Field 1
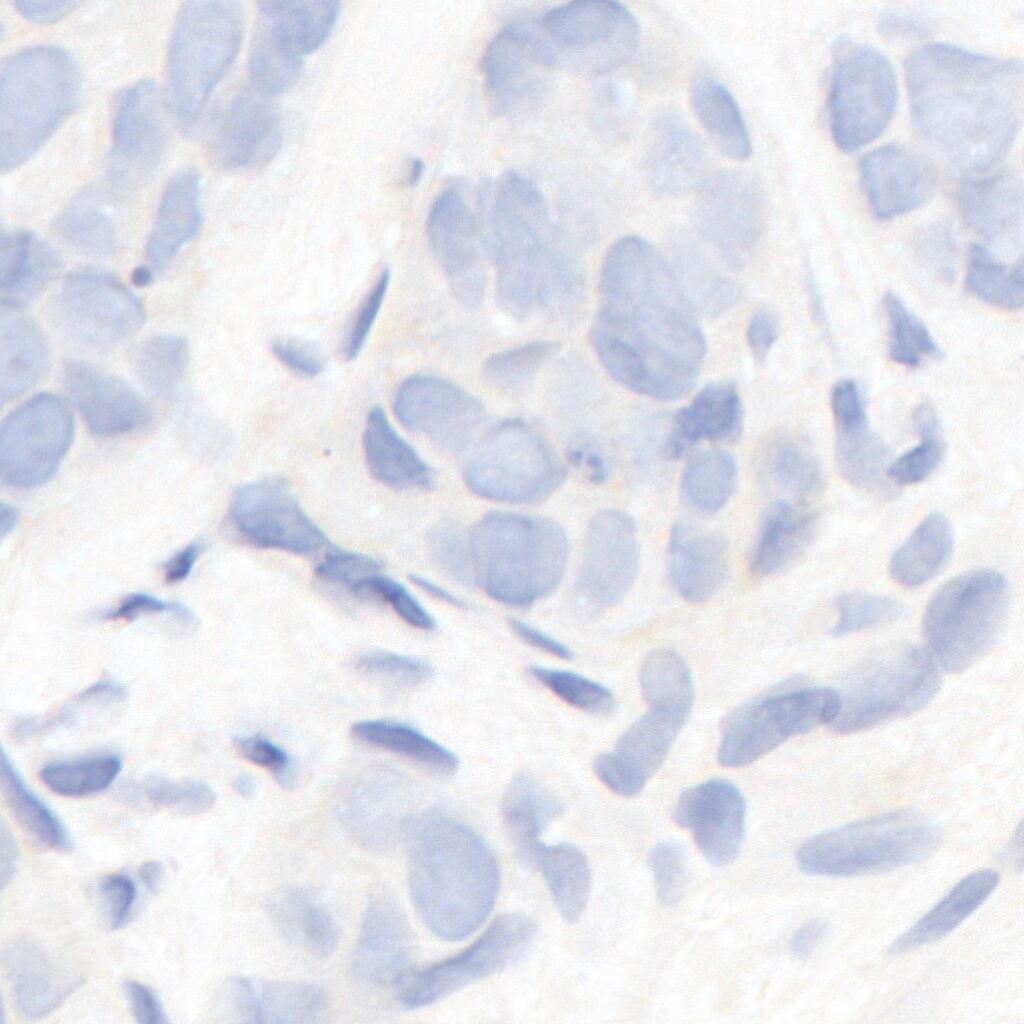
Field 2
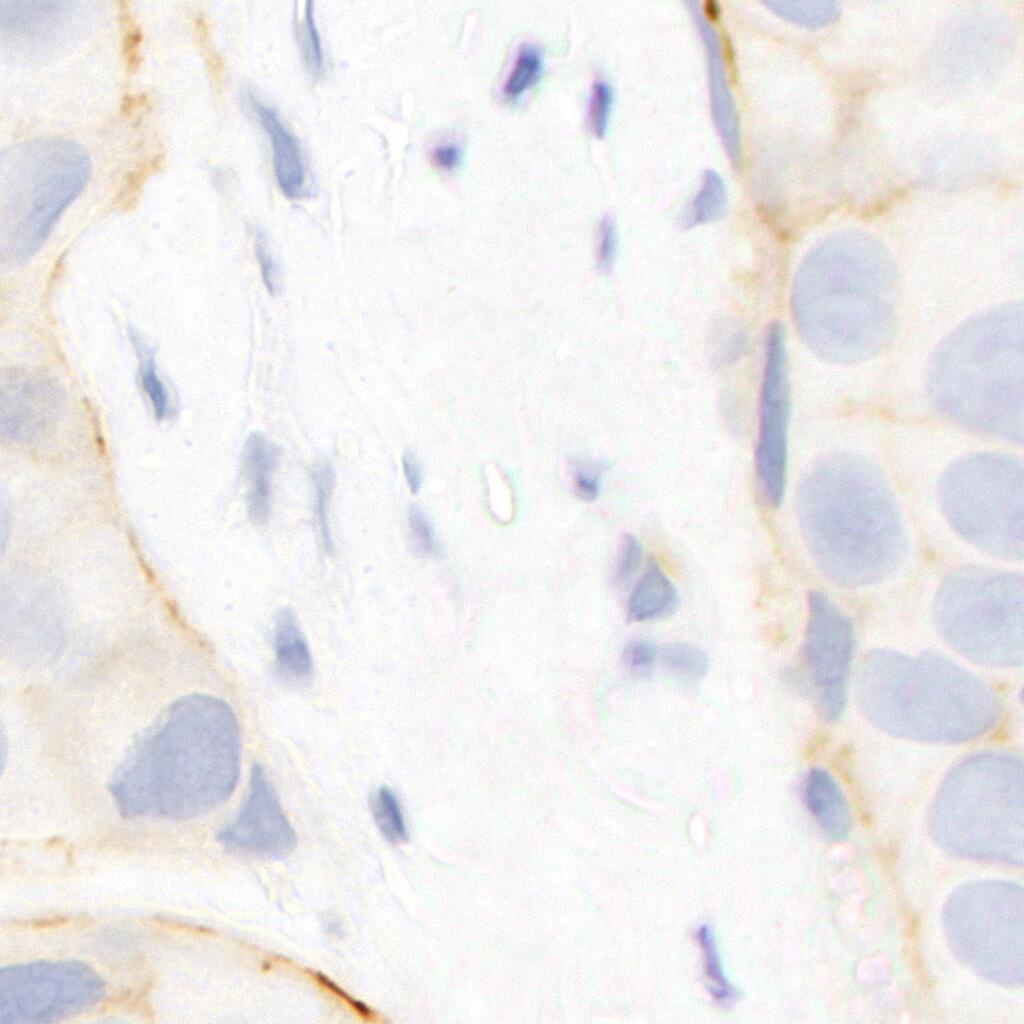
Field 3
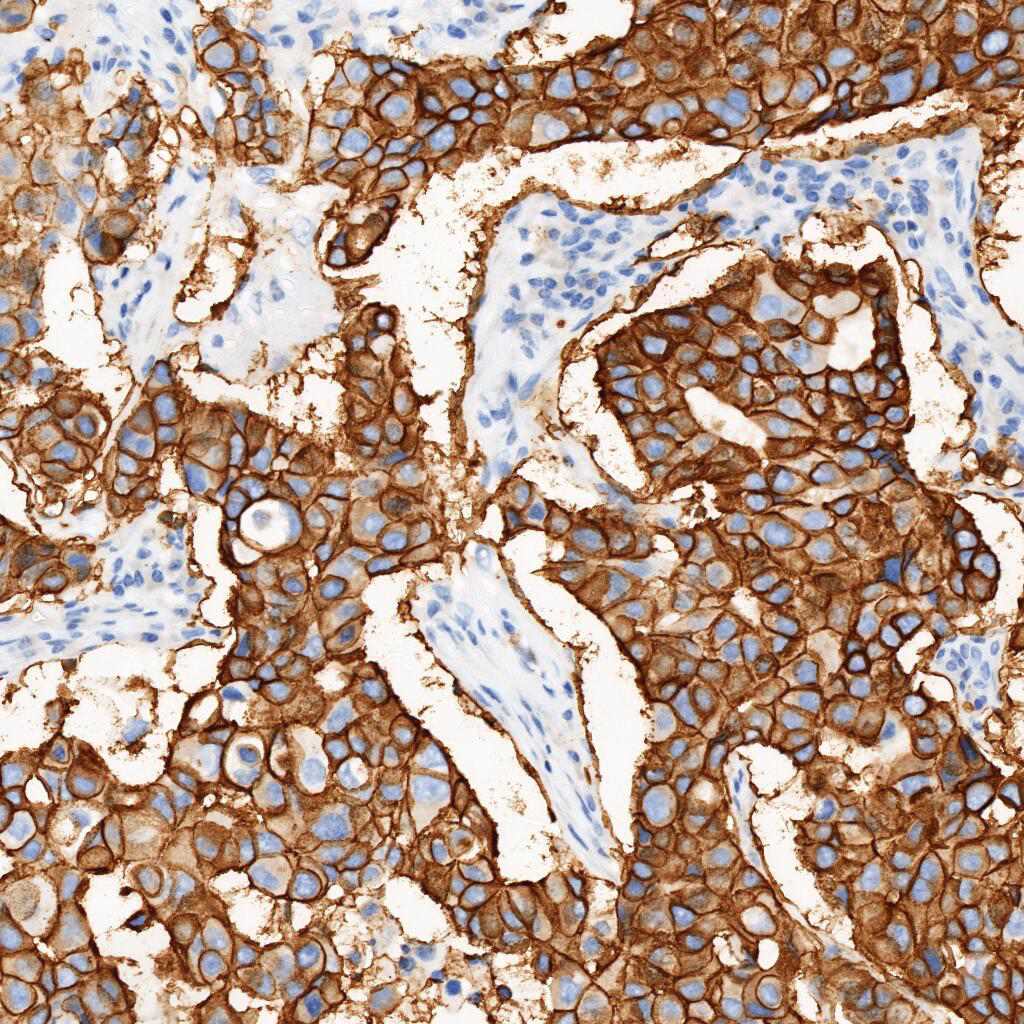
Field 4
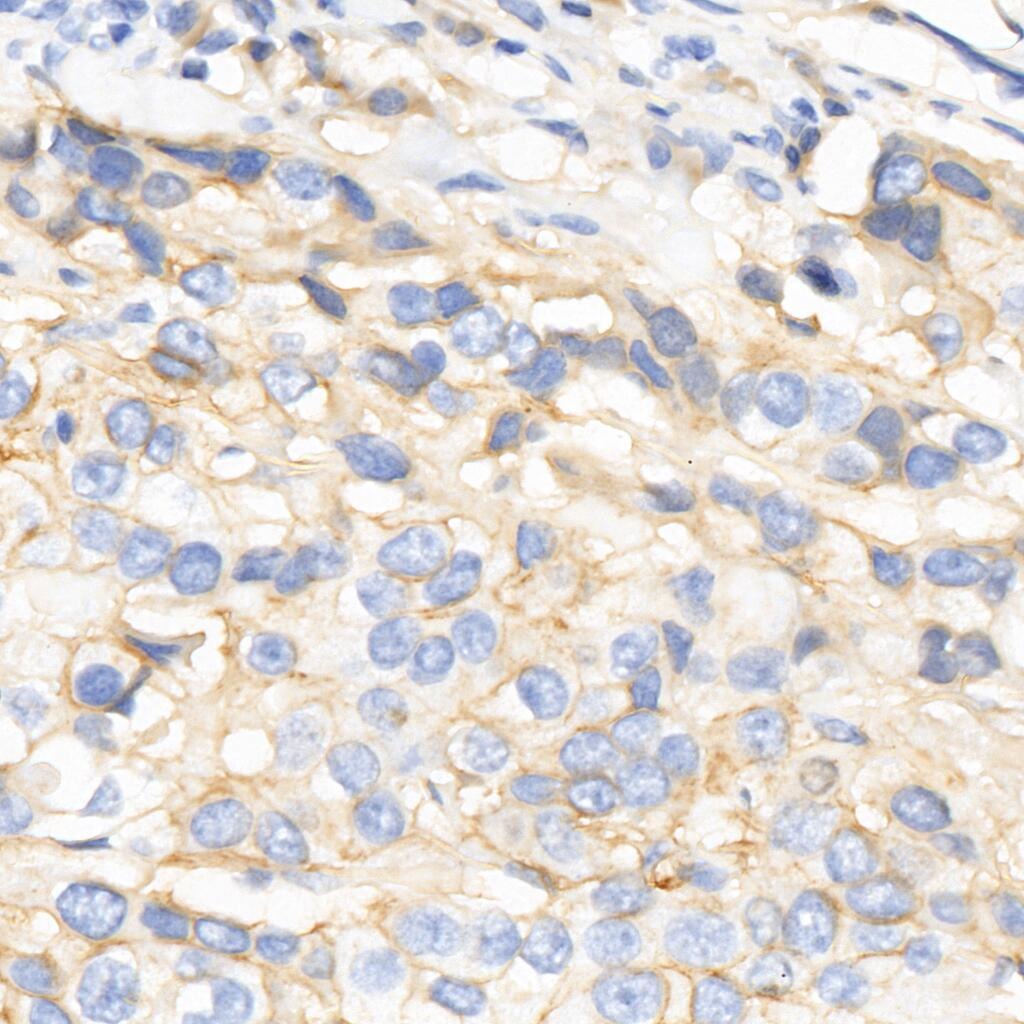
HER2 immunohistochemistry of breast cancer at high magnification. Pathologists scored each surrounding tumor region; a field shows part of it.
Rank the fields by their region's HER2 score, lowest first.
Field 1 (0), Field 2 (1+), Field 4 (2+), Field 3 (3+).
Field 1: negative.
Field 2: negative.
Field 3: positive.
Field 4: equivocal.